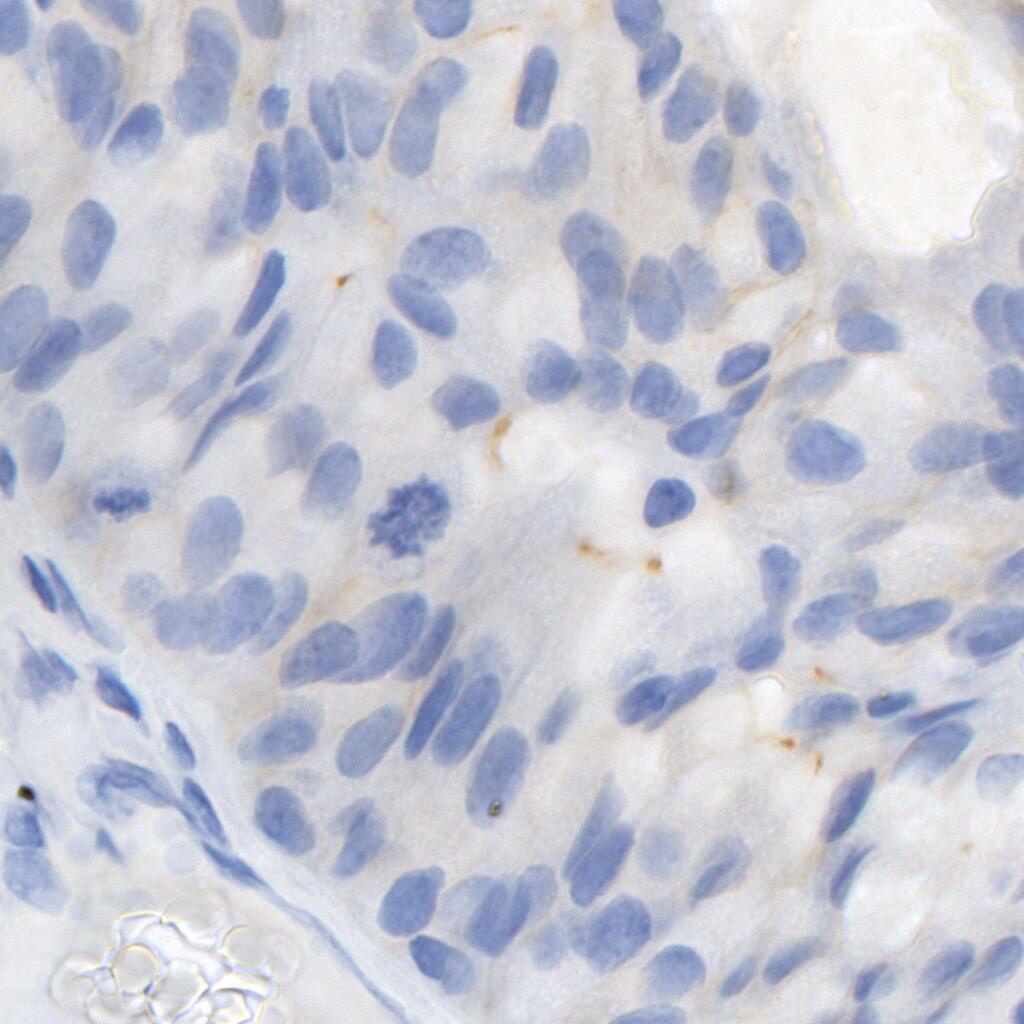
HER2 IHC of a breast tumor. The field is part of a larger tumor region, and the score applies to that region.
IHC score of the tumor region: 0
Interpretation: negative